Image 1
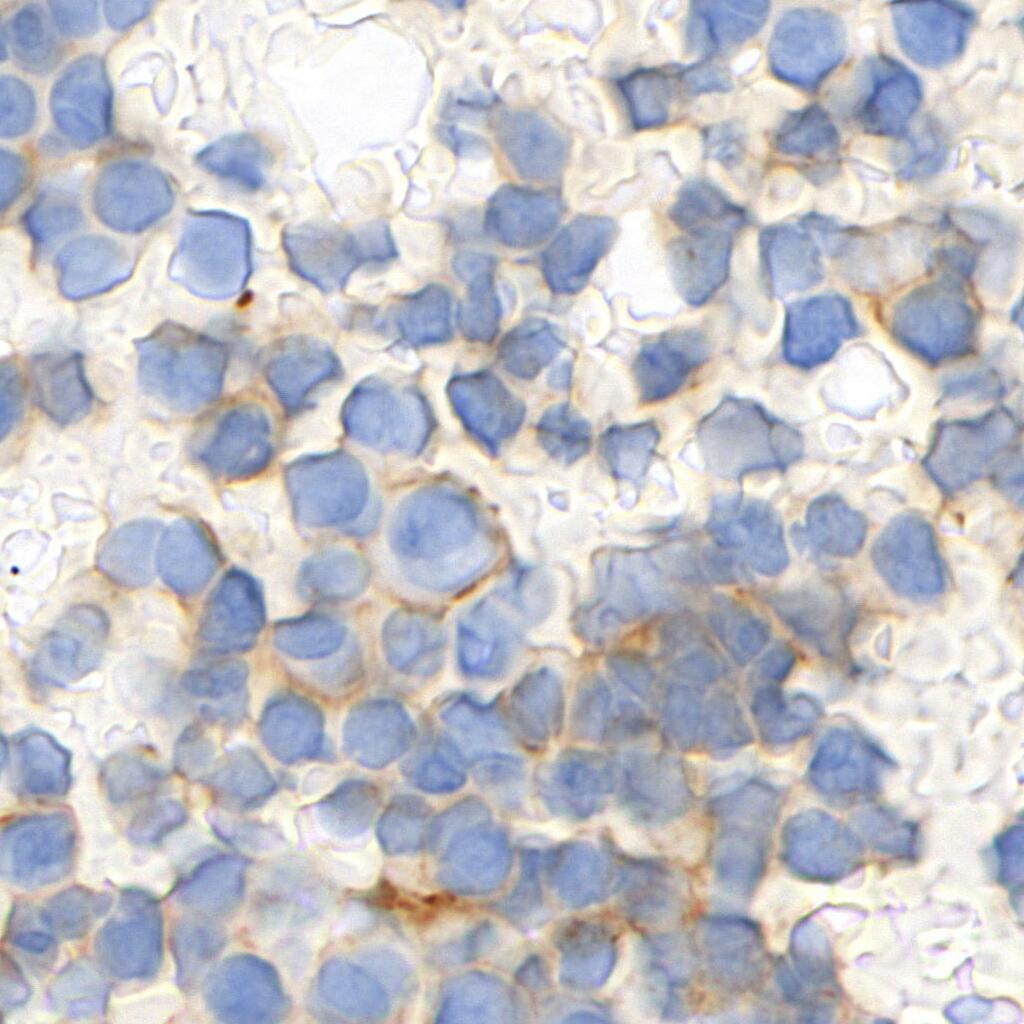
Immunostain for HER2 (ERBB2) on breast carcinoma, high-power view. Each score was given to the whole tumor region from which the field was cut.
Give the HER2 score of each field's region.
The region scores 1+, a score defined as faint or weak, incomplete membrane staining. The result is negative.
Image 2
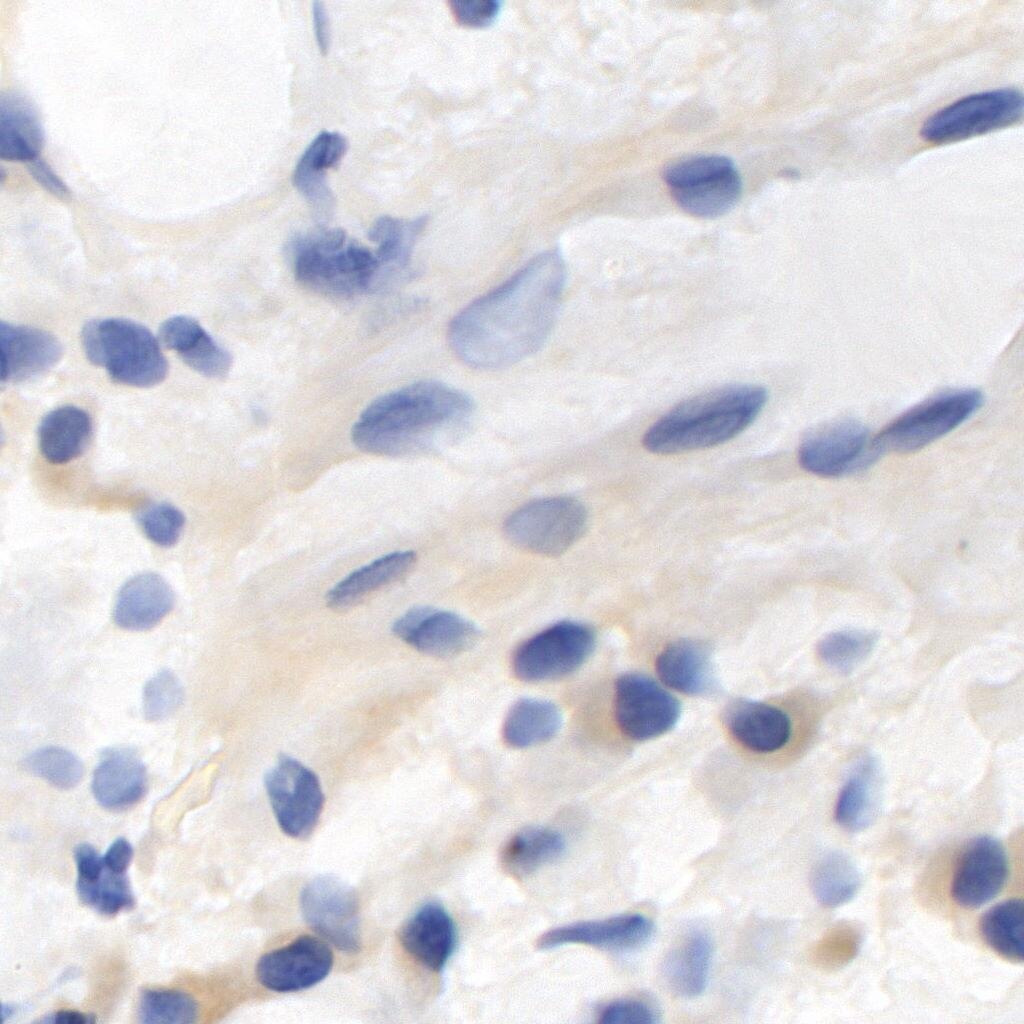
The region is negative for HER2 by immunohistochemistry (score 0).
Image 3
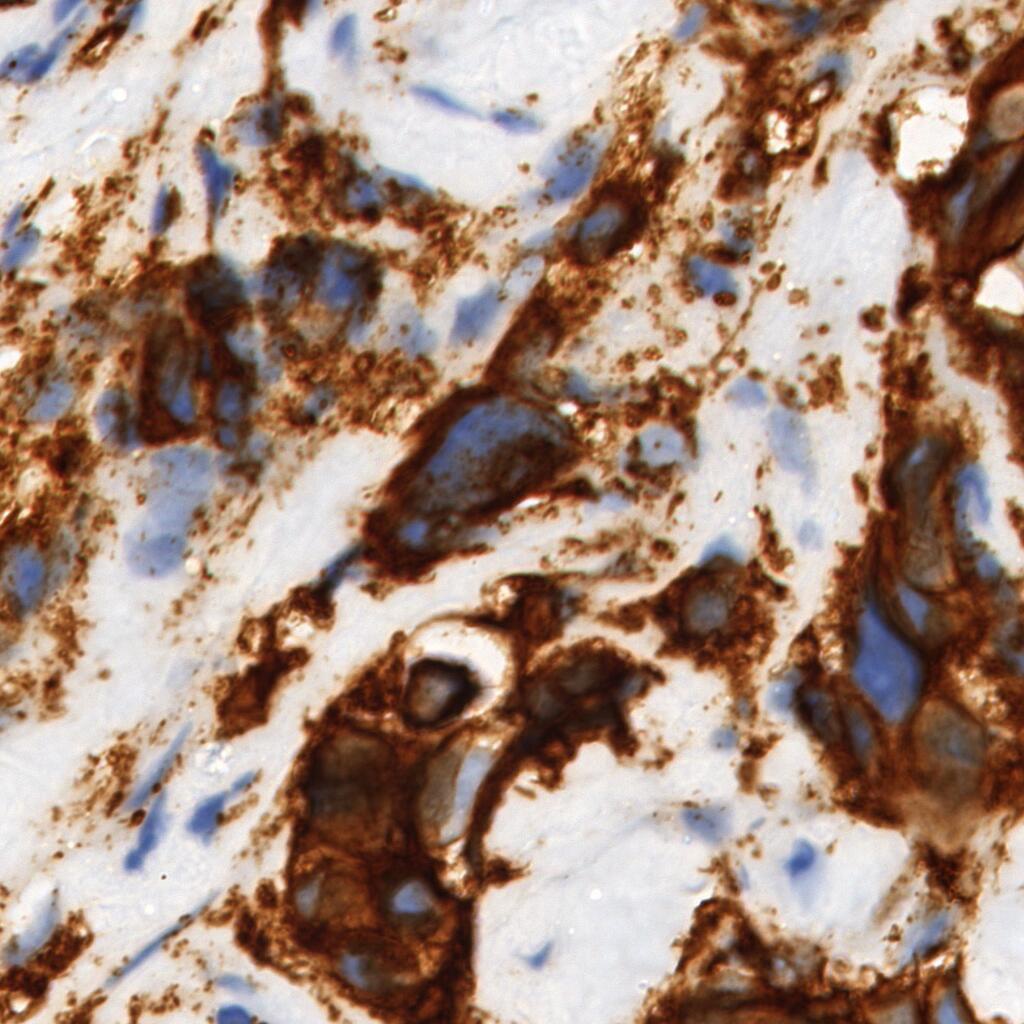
HER2 score of the region: 3+ (positive).